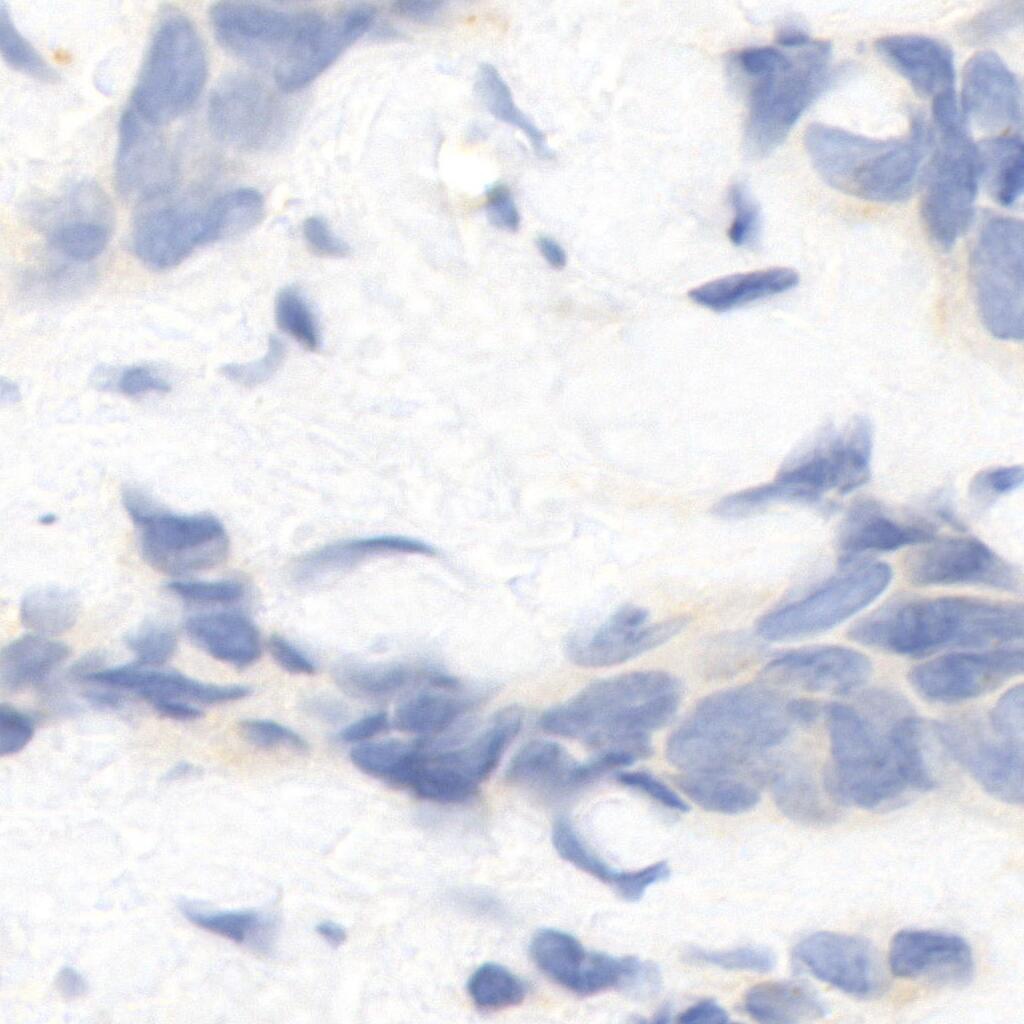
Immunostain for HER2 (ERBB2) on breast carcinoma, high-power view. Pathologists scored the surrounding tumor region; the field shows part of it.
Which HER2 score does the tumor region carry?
Region's HER2 IHC score: 0 (negative).